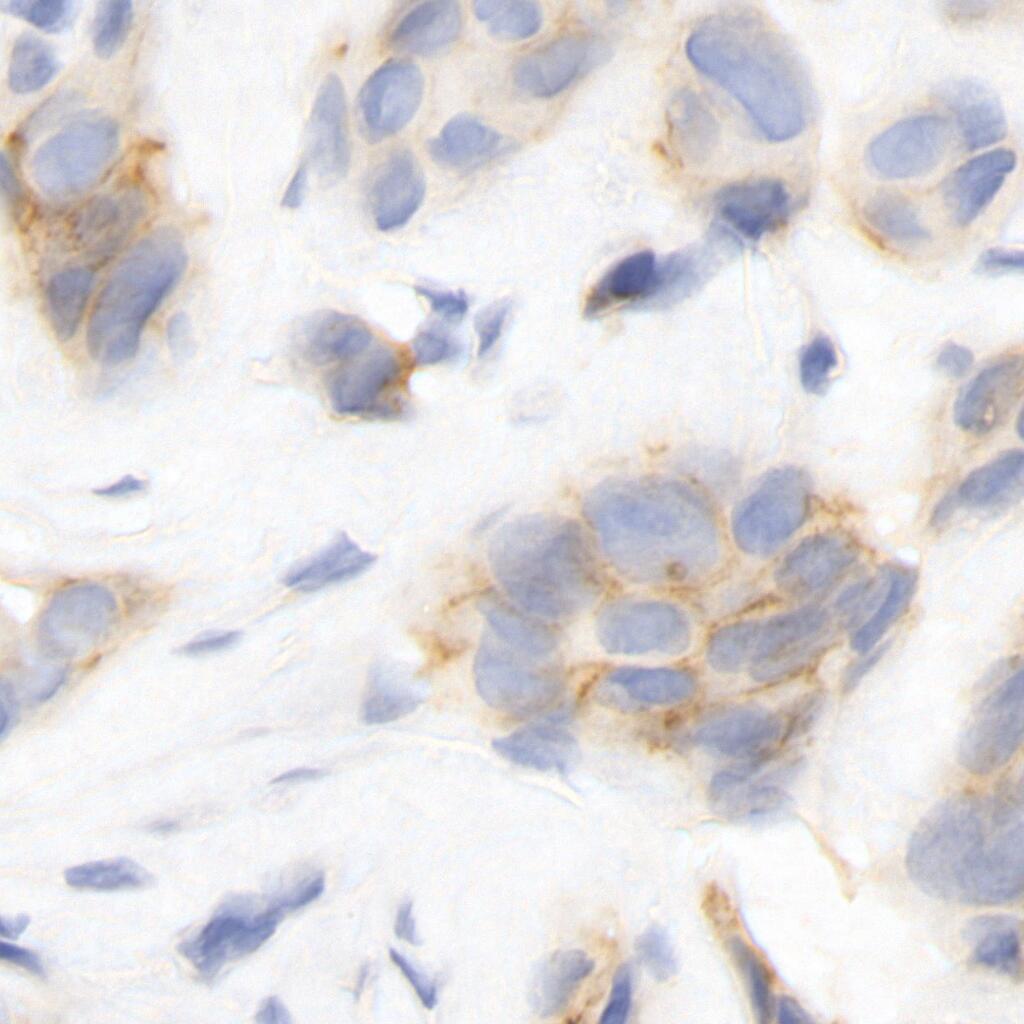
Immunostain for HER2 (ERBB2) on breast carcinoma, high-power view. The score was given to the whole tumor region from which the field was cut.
The region scores 1+, which is negative.